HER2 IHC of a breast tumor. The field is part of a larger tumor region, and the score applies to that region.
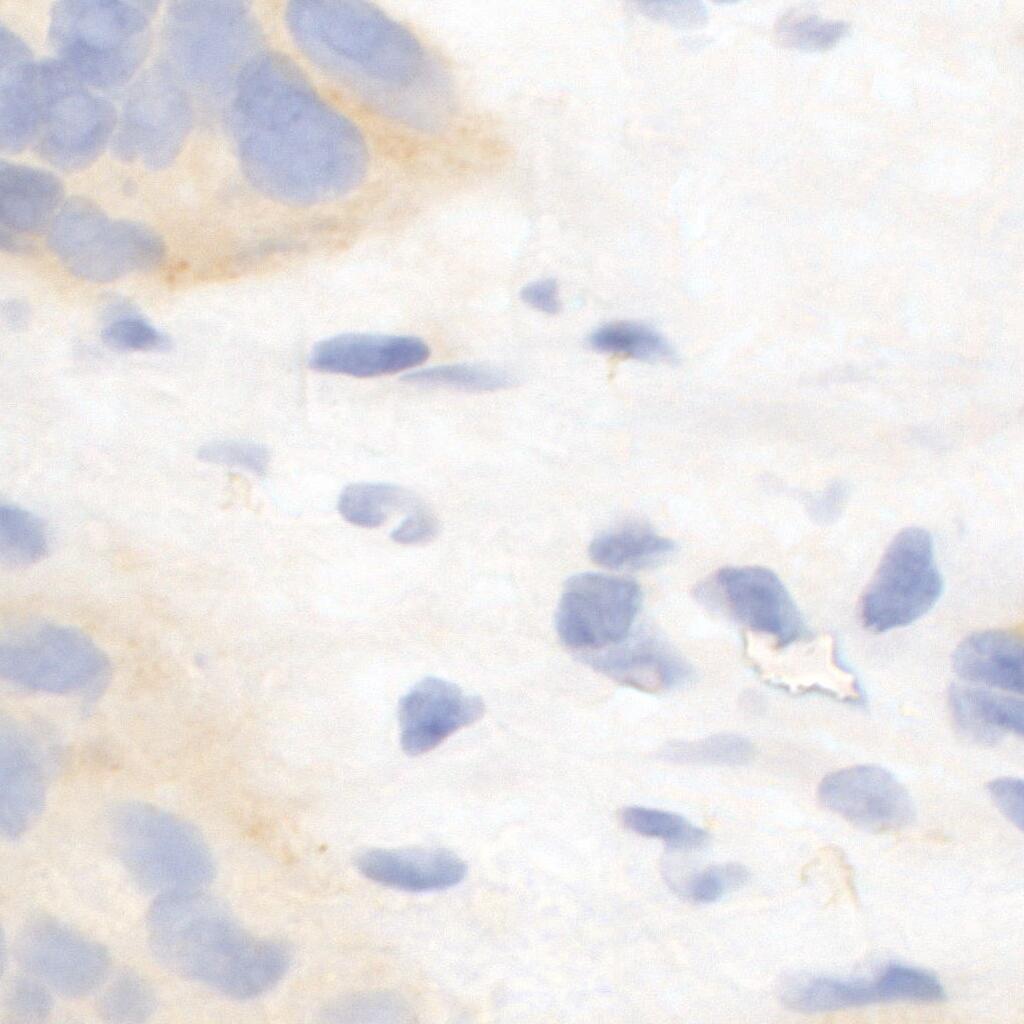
HER2 score of the region: 1+
Interpretation: negative